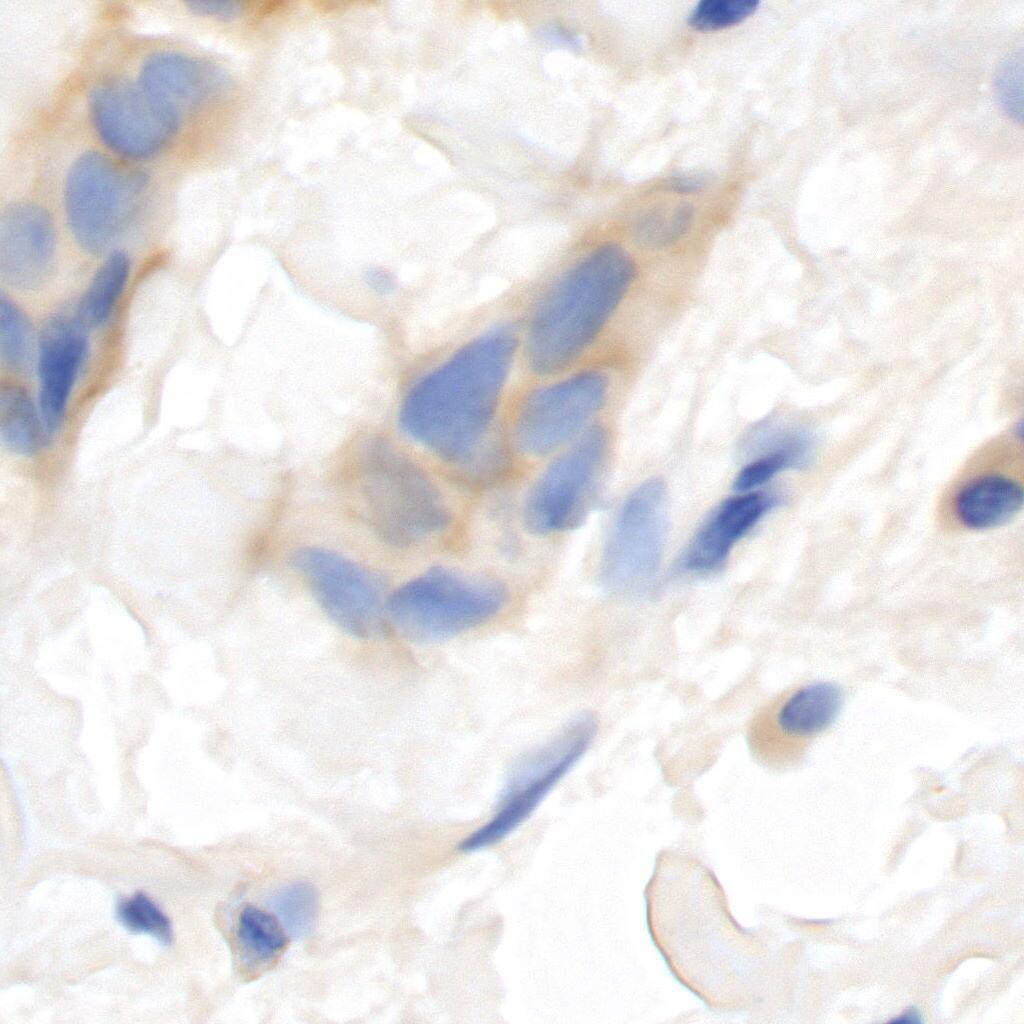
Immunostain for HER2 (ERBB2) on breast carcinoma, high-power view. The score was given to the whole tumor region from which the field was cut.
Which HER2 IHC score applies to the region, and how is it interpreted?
The region is negative for HER2 by immunohistochemistry (score 1+). One field does not decide a patient's score, which is read over all tumor cells in the specimen.